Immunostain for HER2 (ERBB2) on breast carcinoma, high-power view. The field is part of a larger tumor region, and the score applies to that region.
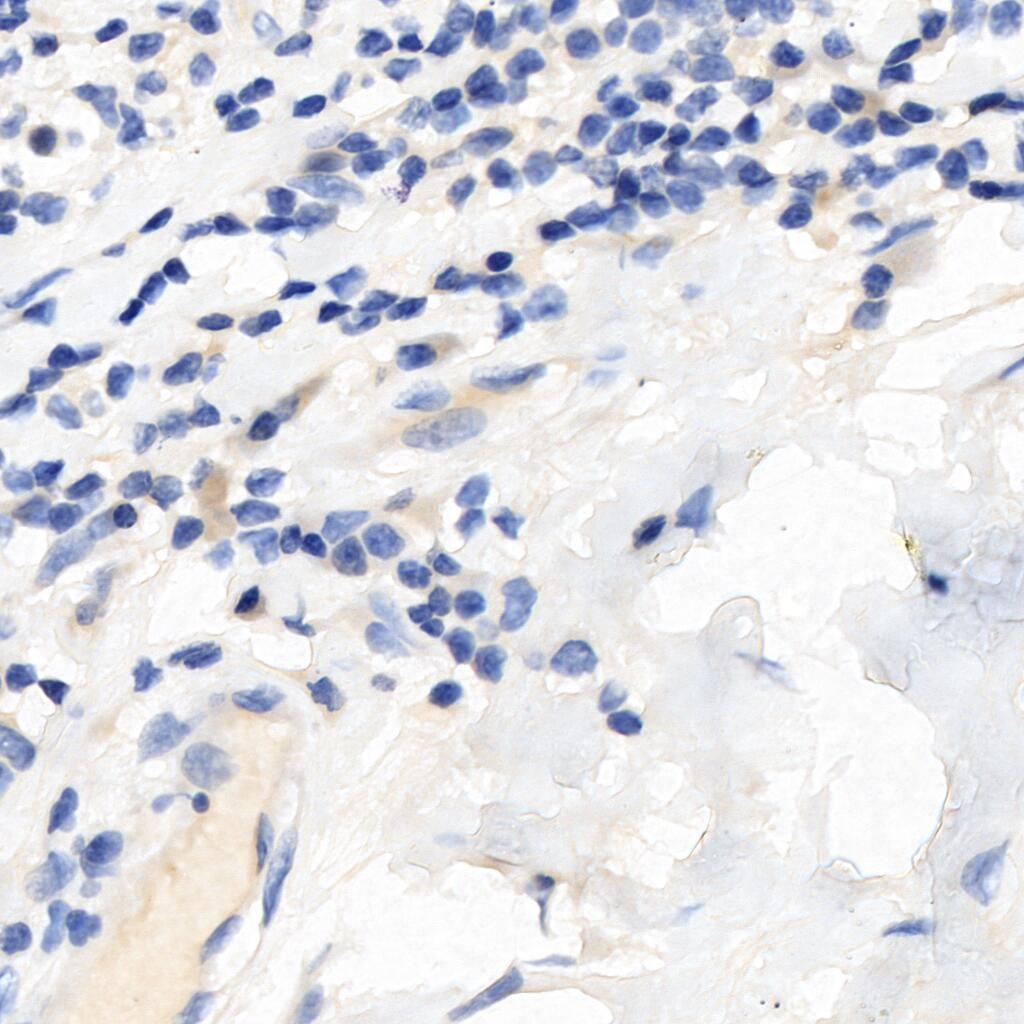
IHC score of the tumor region: 0
Interpretation: negative